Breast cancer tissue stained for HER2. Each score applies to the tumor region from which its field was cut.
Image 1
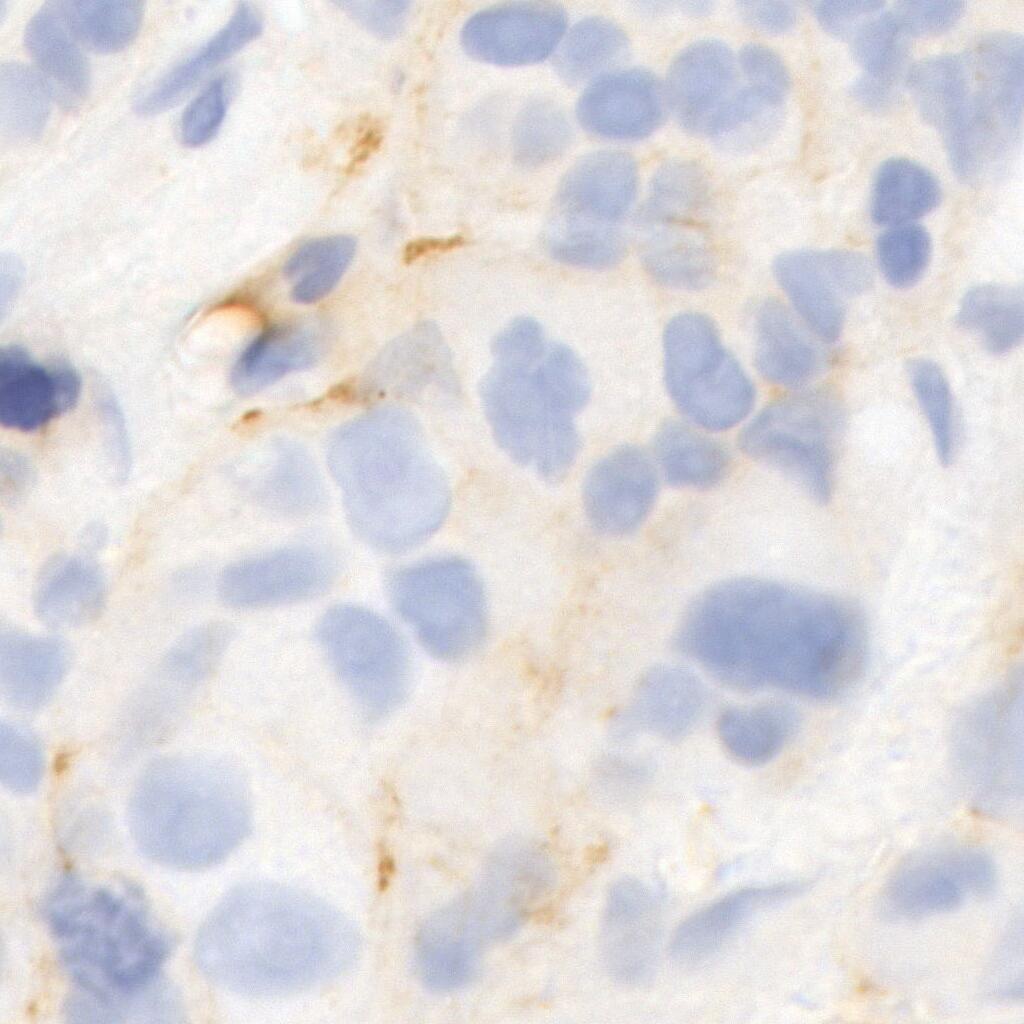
IHC score of the tumor region: 1+
Interpretation: negative
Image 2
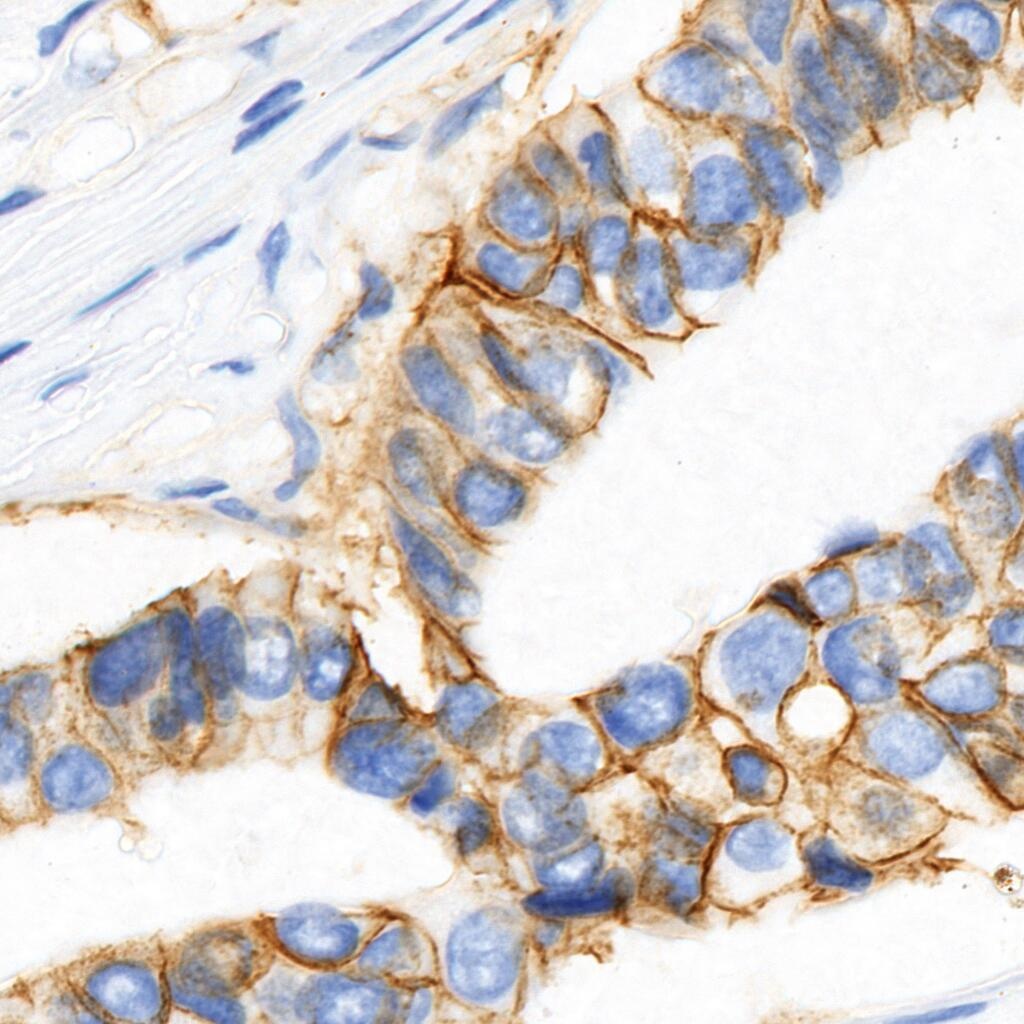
Region's HER2 IHC score: 2+
Interpretation: equivocal